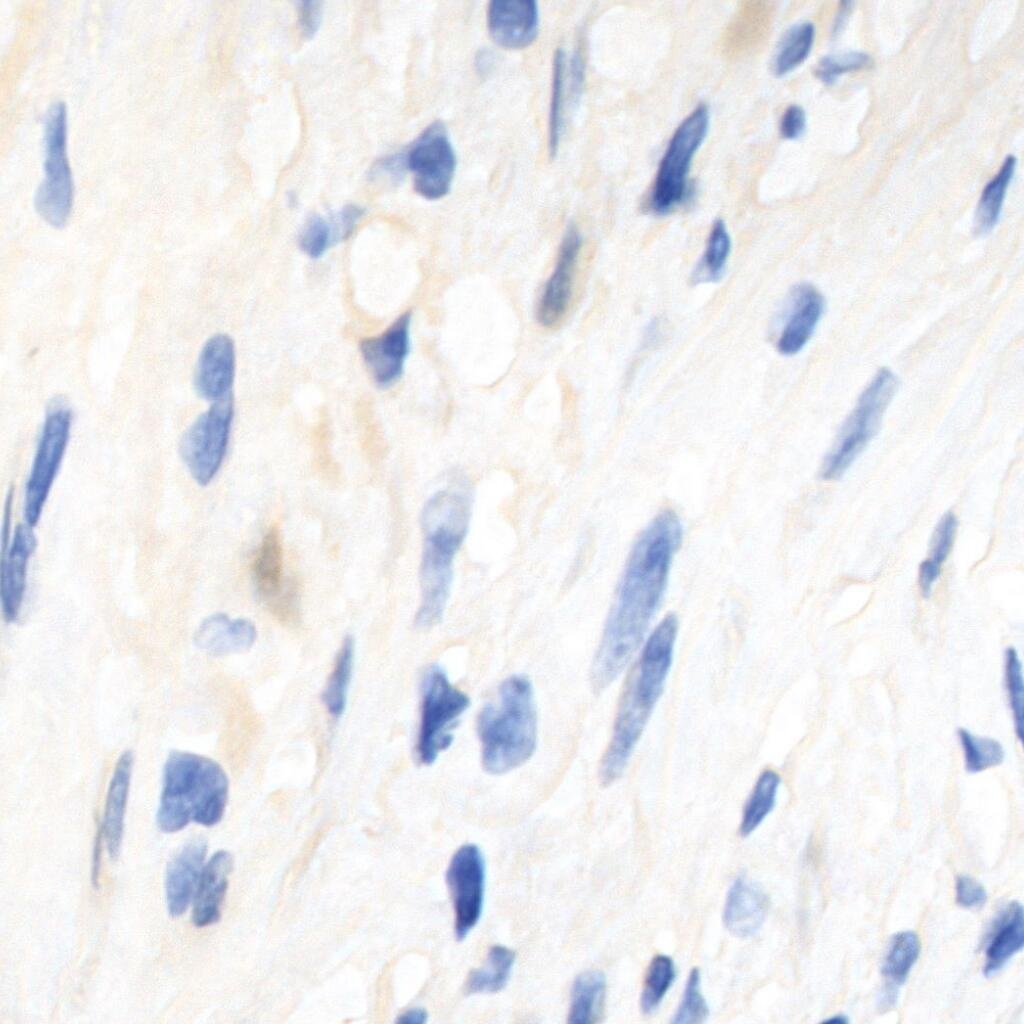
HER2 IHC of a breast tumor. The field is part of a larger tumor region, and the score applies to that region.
IHC score of the tumor region: 0, negative. A patient's HER2 score is read over the whole tumor, not one field.